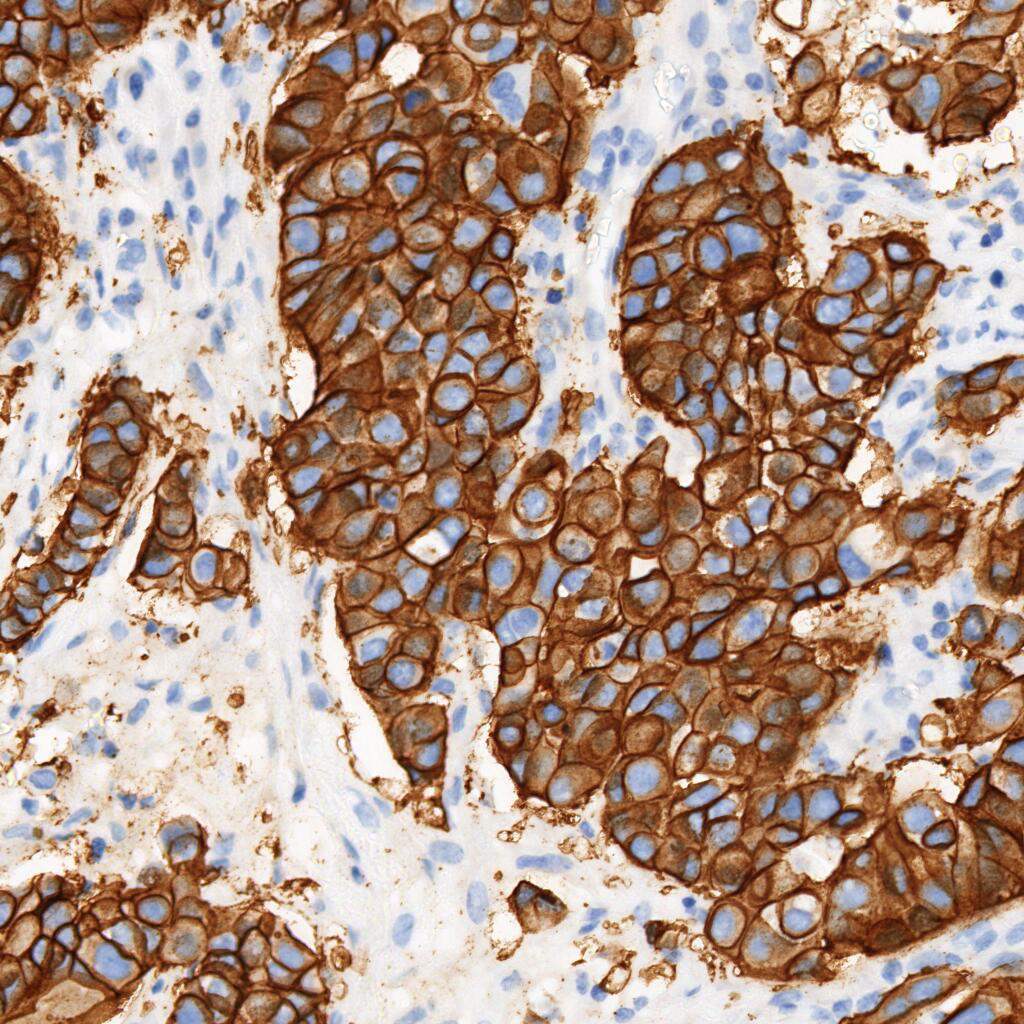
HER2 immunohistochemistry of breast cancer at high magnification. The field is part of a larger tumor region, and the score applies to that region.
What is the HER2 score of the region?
The region scores 3+, a score defined as strong, complete circumferential membrane staining in more than 10% of tumor cells. The result is positive.